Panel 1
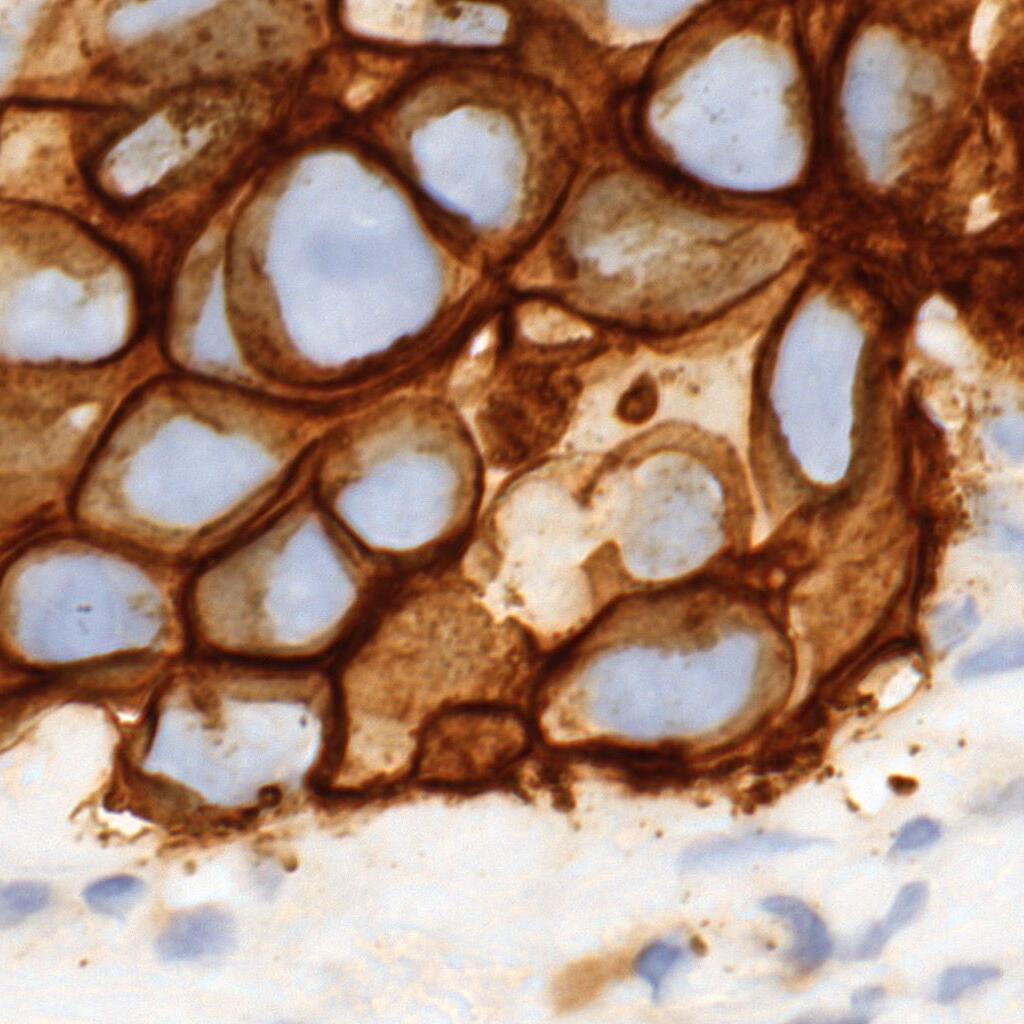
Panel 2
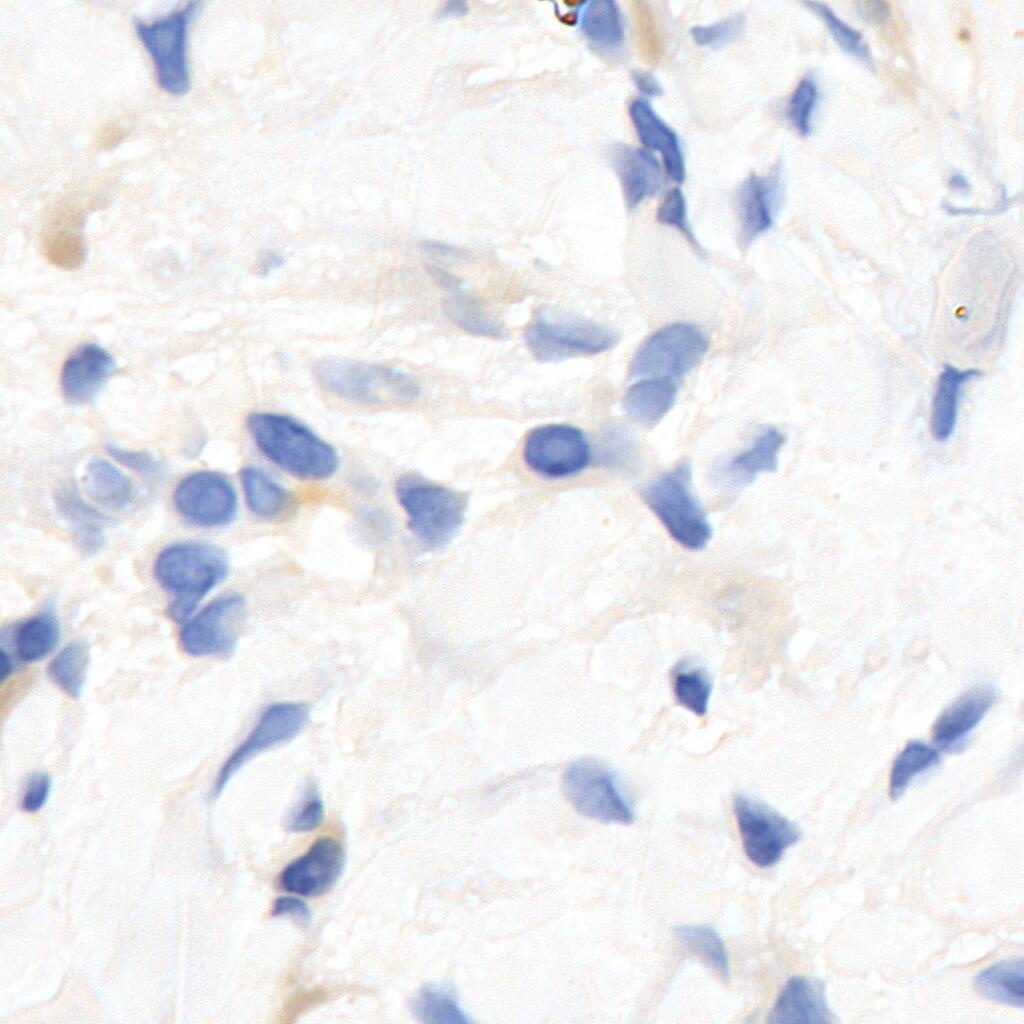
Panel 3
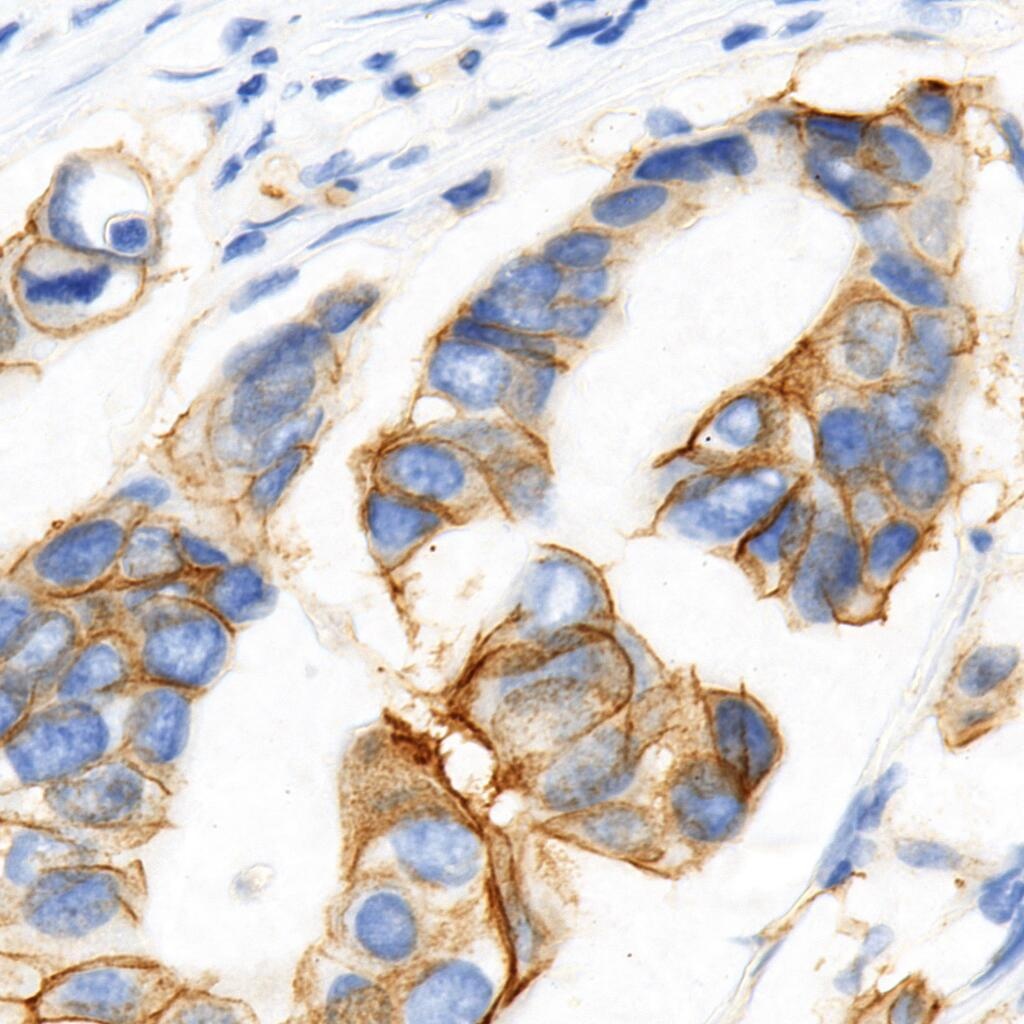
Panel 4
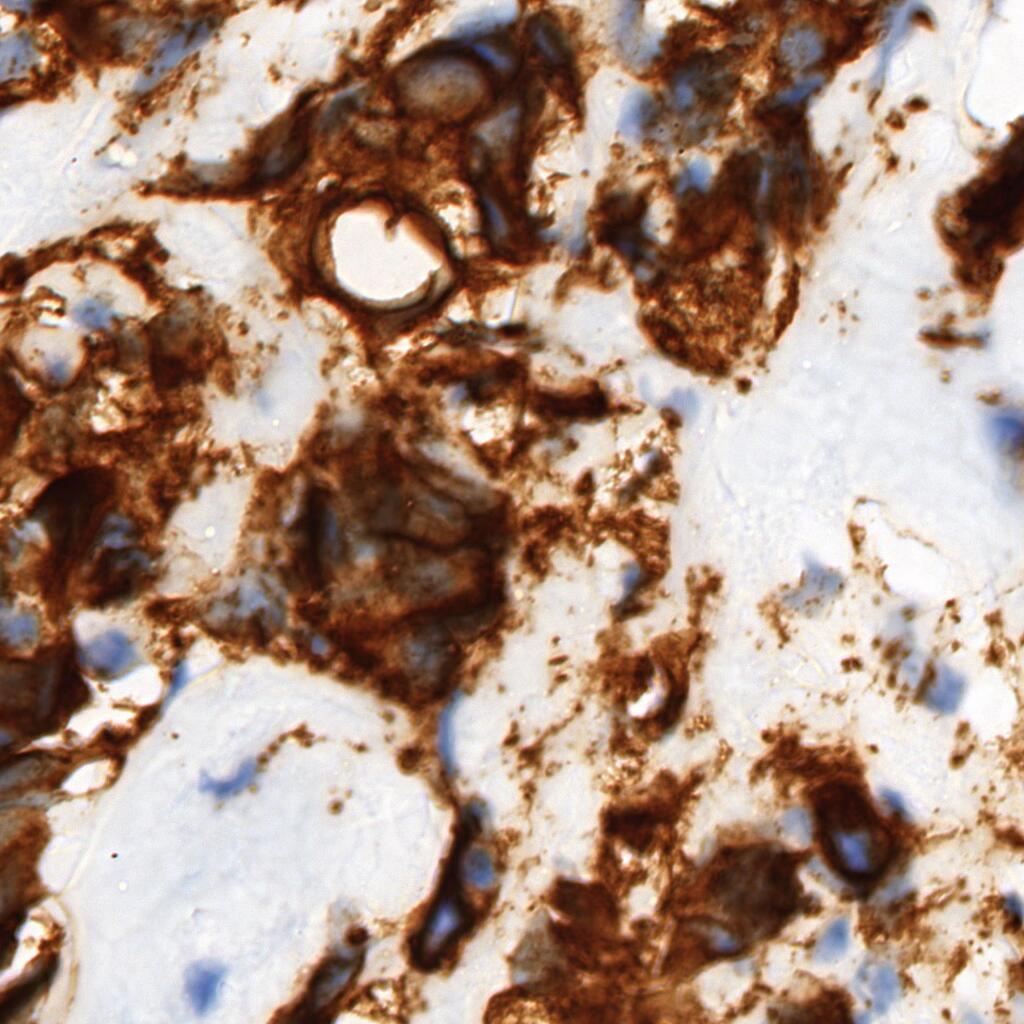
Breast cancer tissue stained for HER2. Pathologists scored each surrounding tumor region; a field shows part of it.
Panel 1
{"region_her2_score": "3+", "interpretation": "positive"}
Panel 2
{"region_her2_score": "0", "interpretation": "negative"}
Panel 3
{"region_her2_ihc_score": "2+", "interpretation": "equivocal"}
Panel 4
{"region_her2_ihc_score": "3+", "interpretation": "positive"}